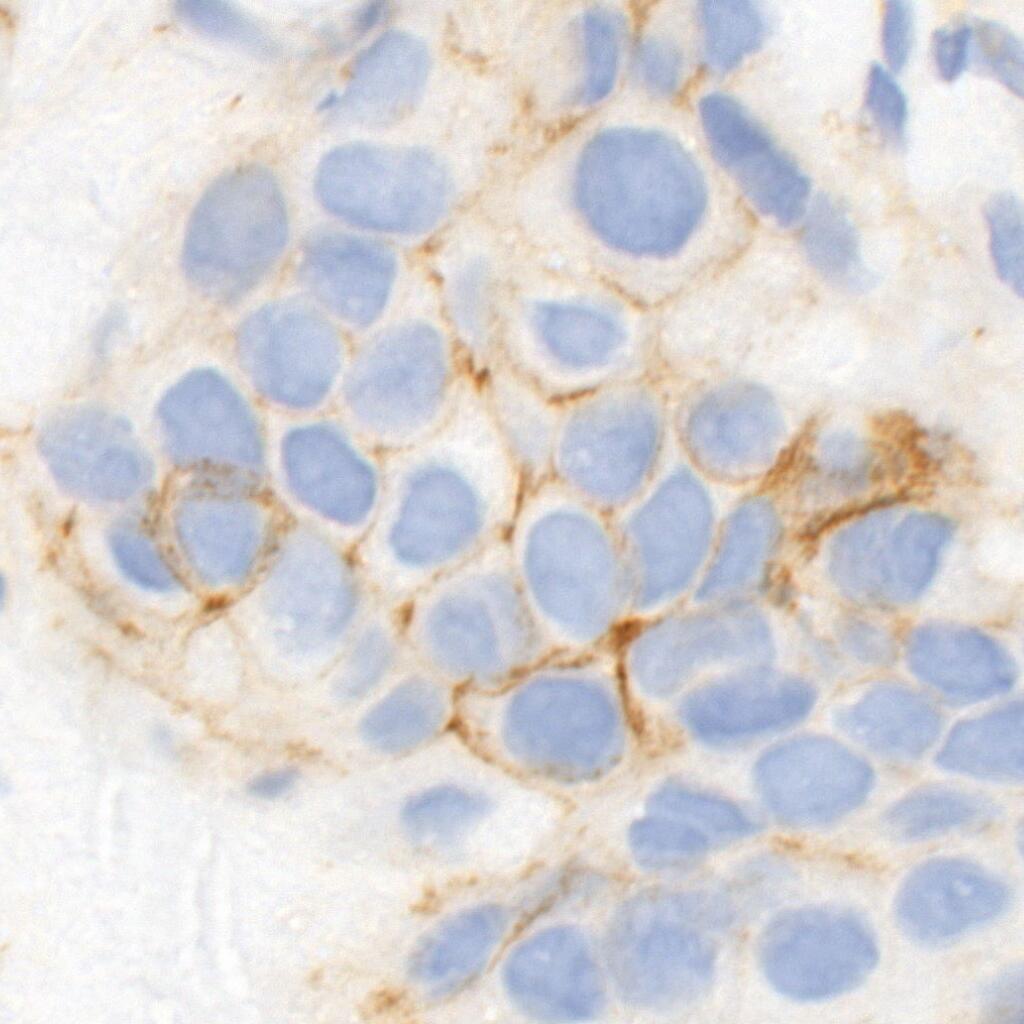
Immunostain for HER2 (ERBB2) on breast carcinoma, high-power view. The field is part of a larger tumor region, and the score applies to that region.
The region is negative for HER2 by immunohistochemistry (score 1+).